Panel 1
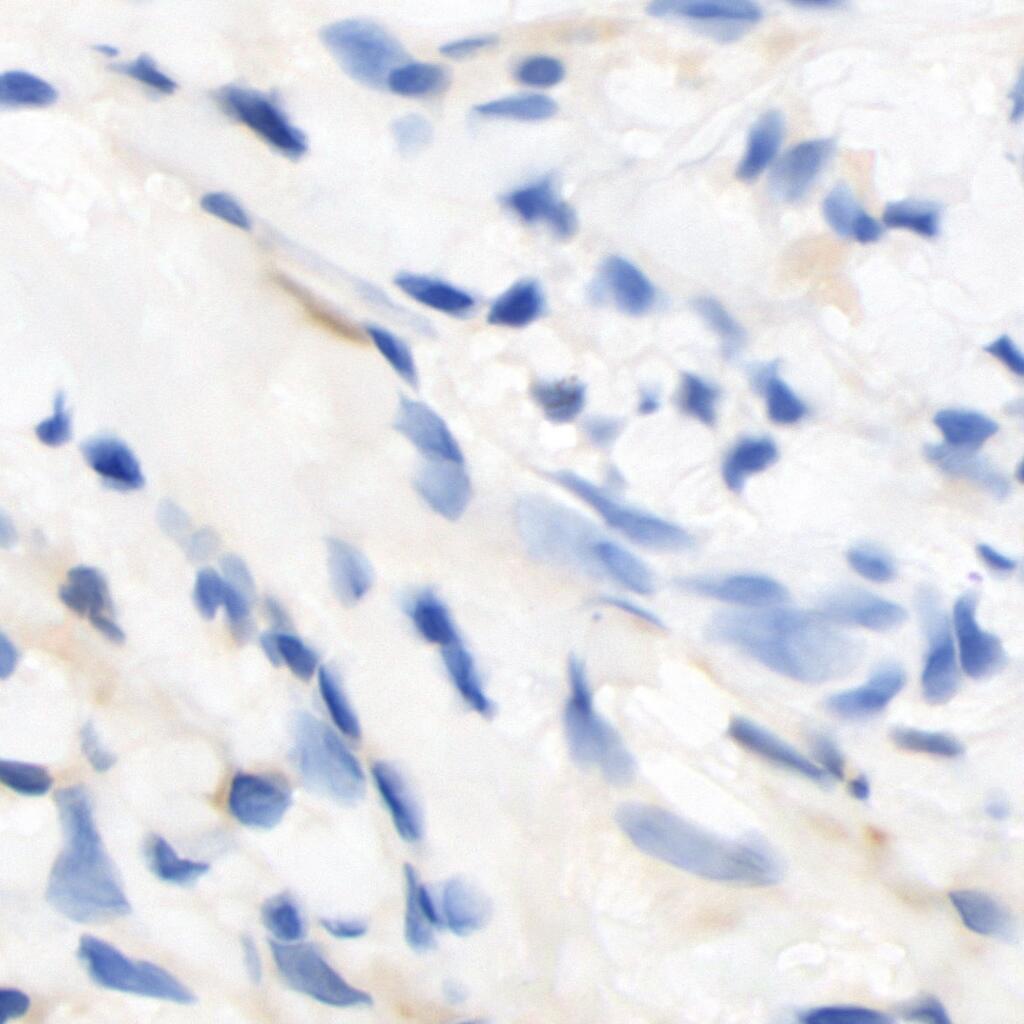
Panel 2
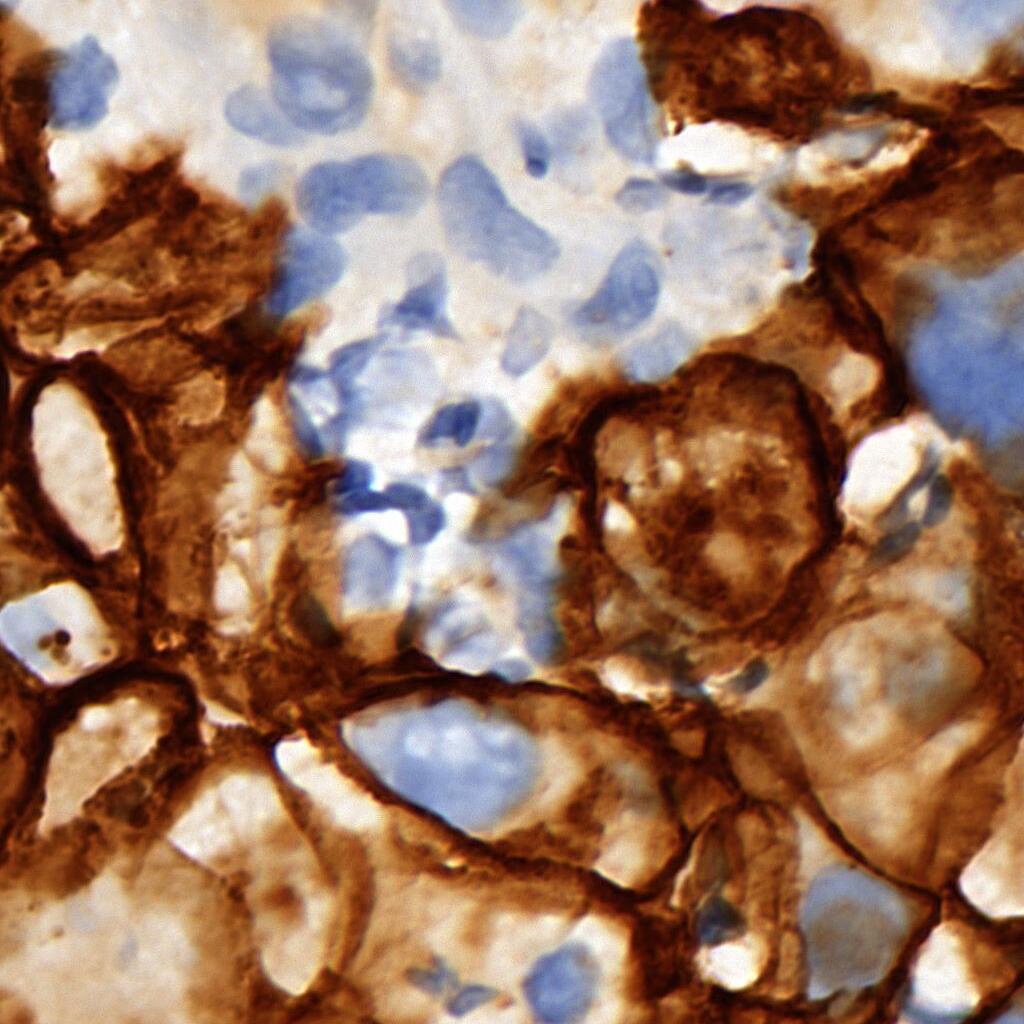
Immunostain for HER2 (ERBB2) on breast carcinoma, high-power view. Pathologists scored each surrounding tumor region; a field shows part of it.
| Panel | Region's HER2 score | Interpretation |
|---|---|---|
| 1 | 0 | negative |
| 2 | 3+ | positive |